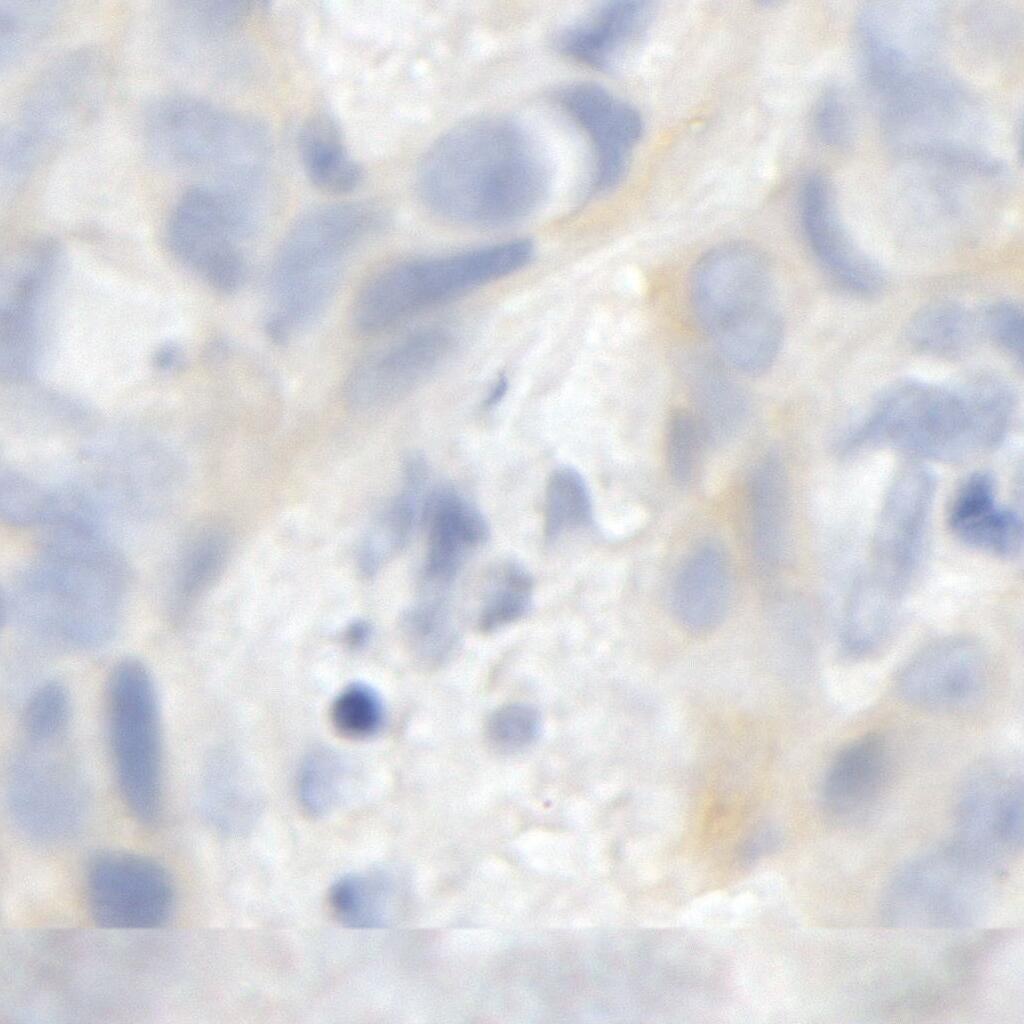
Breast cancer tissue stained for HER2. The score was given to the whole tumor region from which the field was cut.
IHC score of the tumor region: 1+
Interpretation: negative